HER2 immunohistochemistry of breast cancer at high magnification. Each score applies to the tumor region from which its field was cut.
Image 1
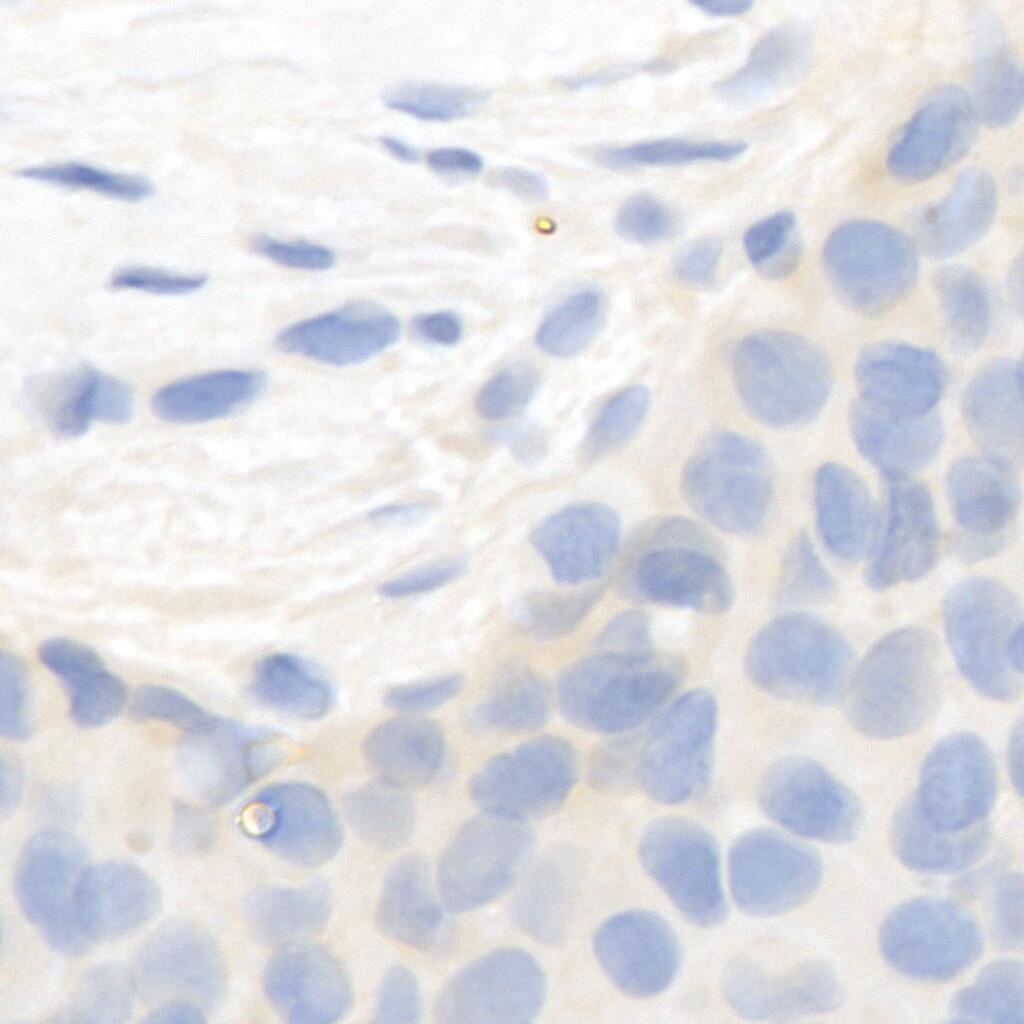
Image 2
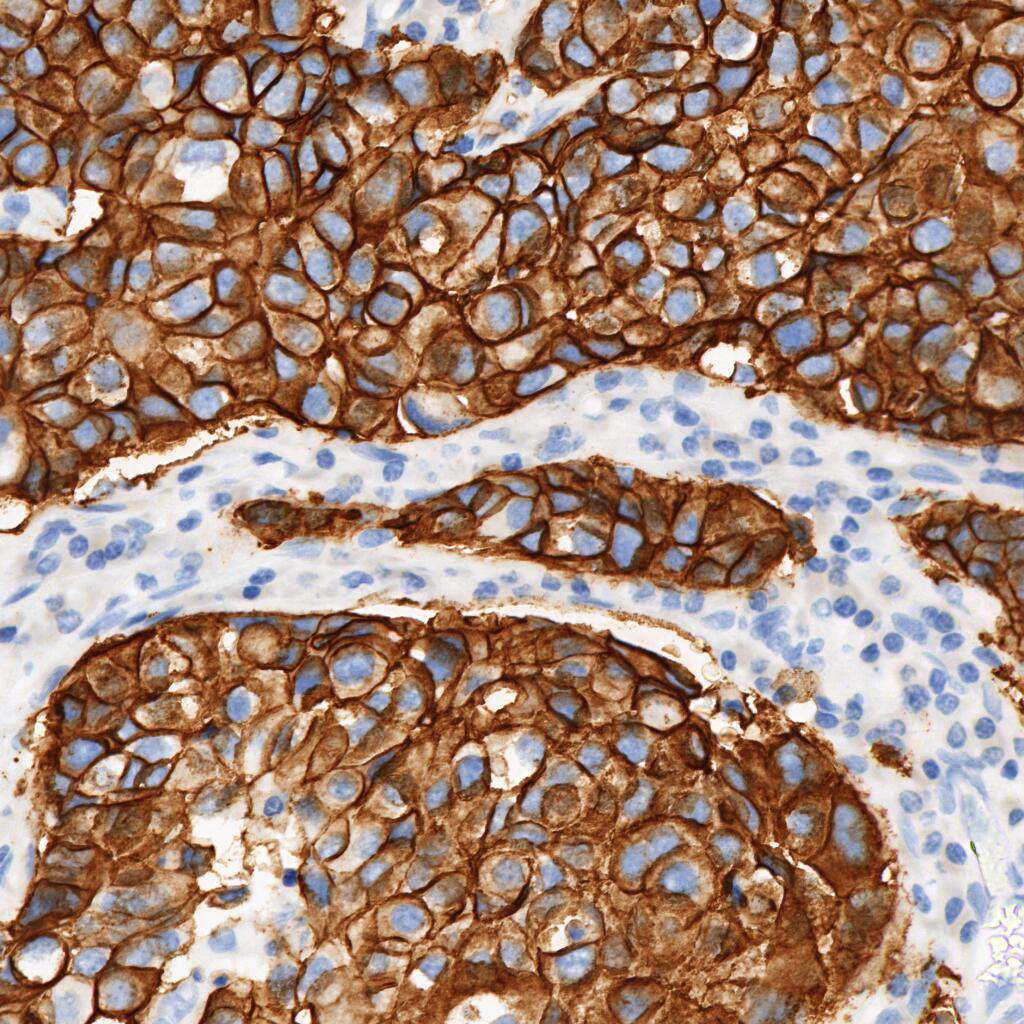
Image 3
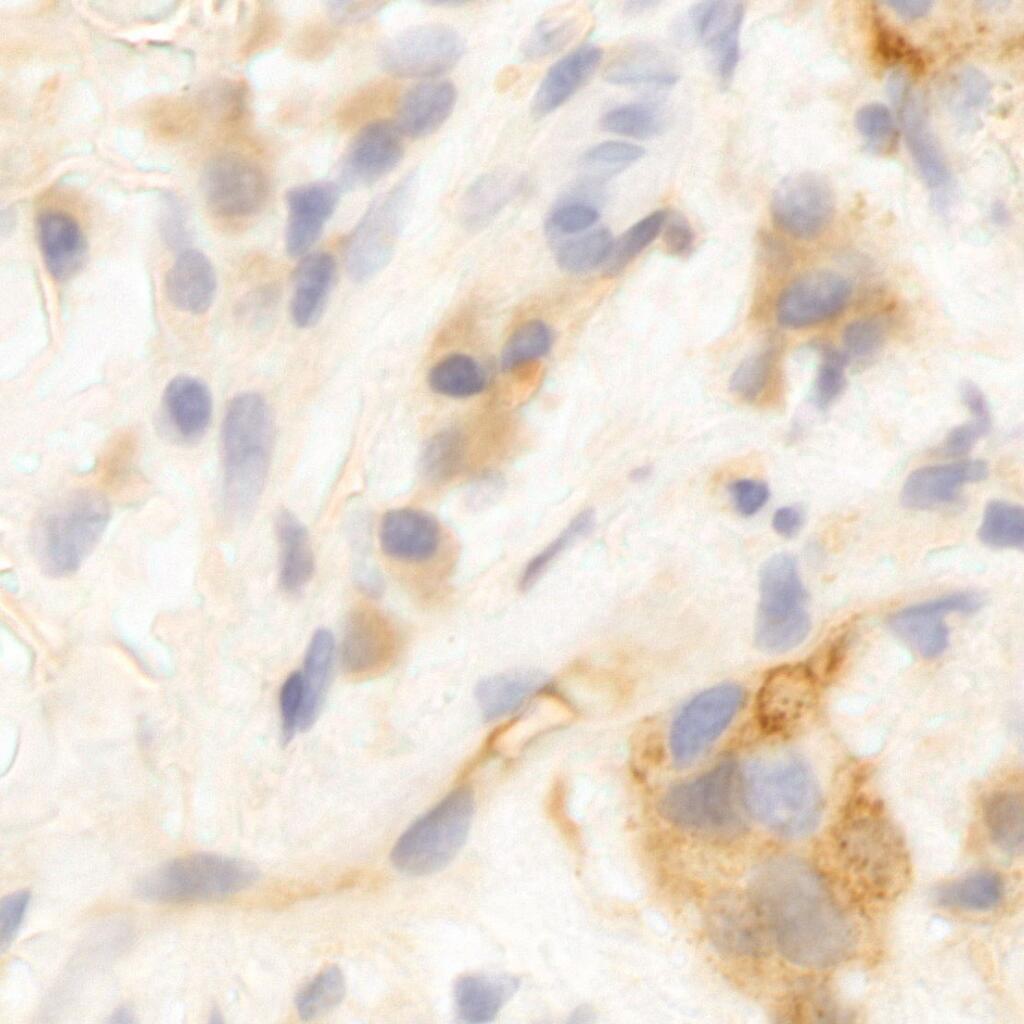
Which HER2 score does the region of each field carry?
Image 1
The region is negative for HER2 by immunohistochemistry (score 0).
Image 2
The region is positive for HER2 by immunohistochemistry (score 3+).
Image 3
HER2 score of the region: 1+, negative.